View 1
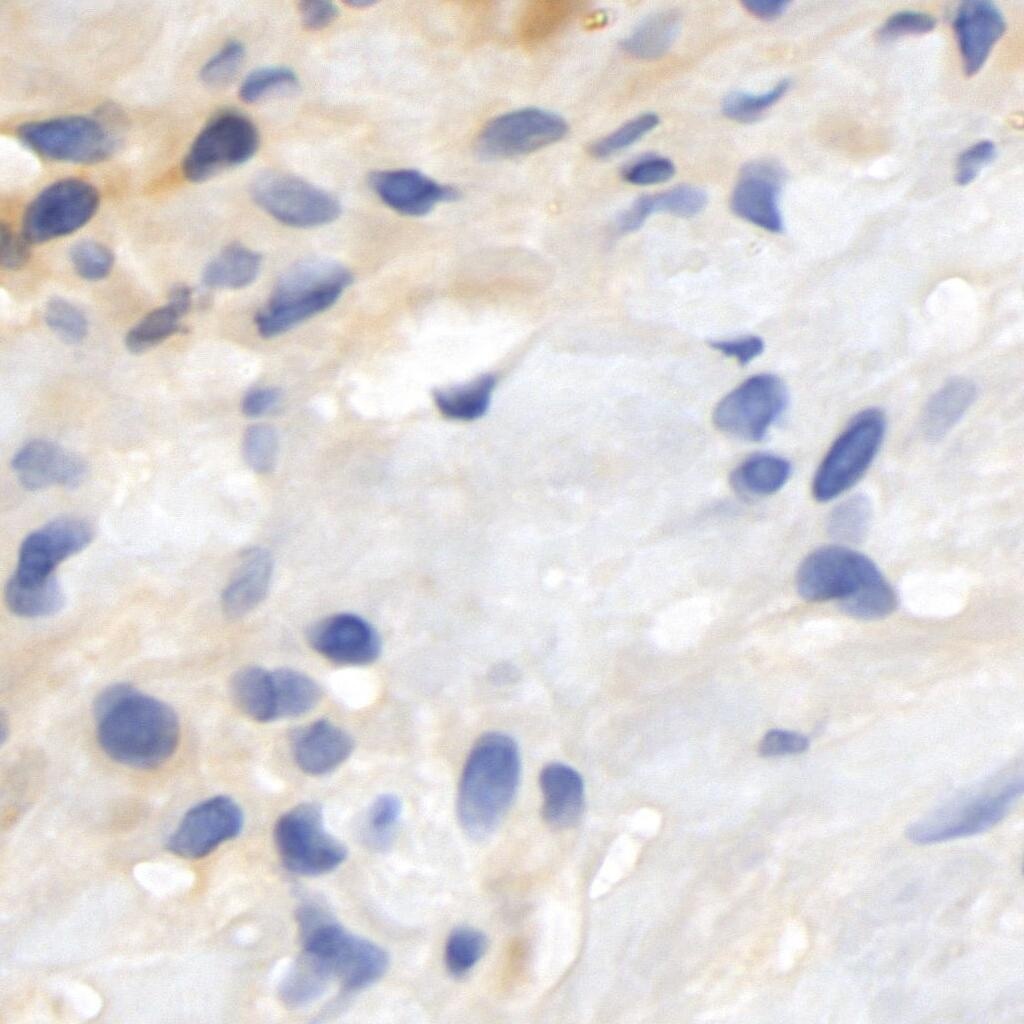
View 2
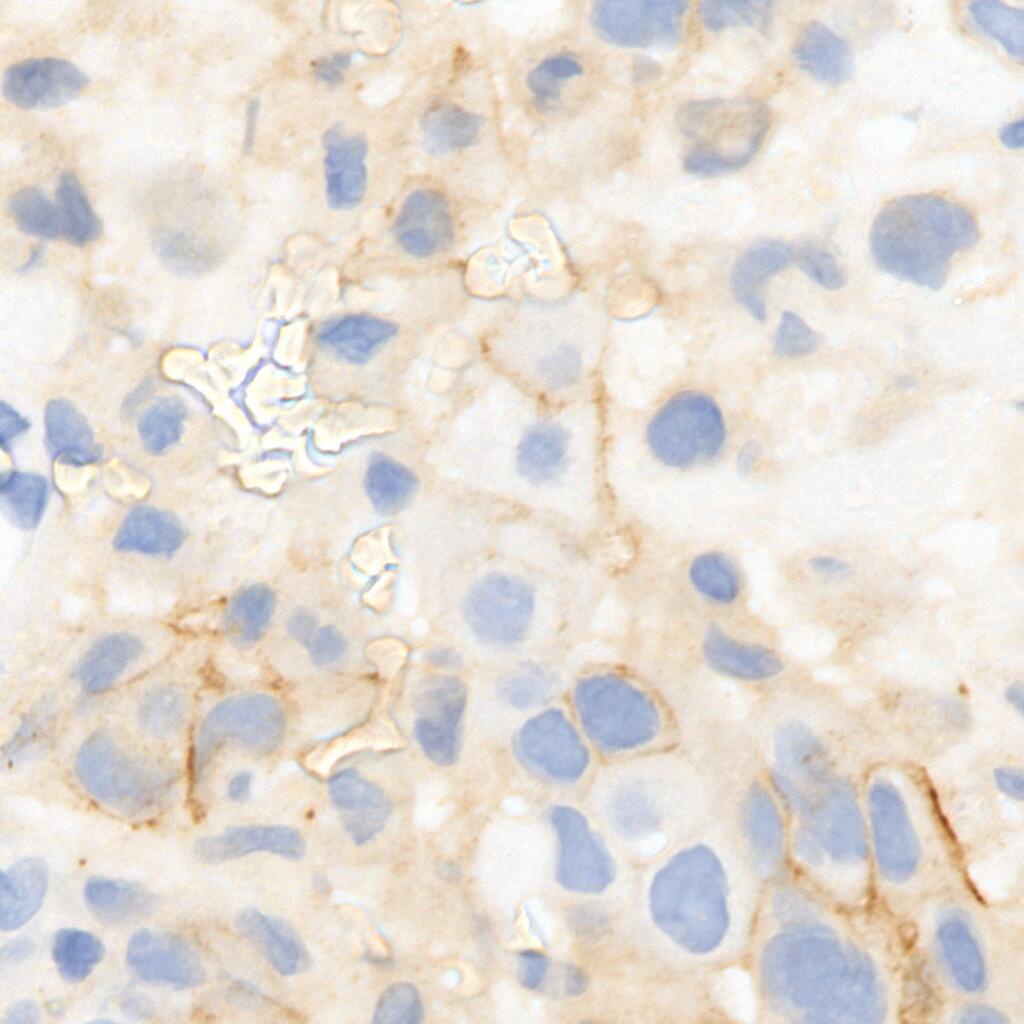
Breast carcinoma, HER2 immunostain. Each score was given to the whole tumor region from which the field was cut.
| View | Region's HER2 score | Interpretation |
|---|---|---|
| 1 | 0 | negative |
| 2 | 1+ | negative |